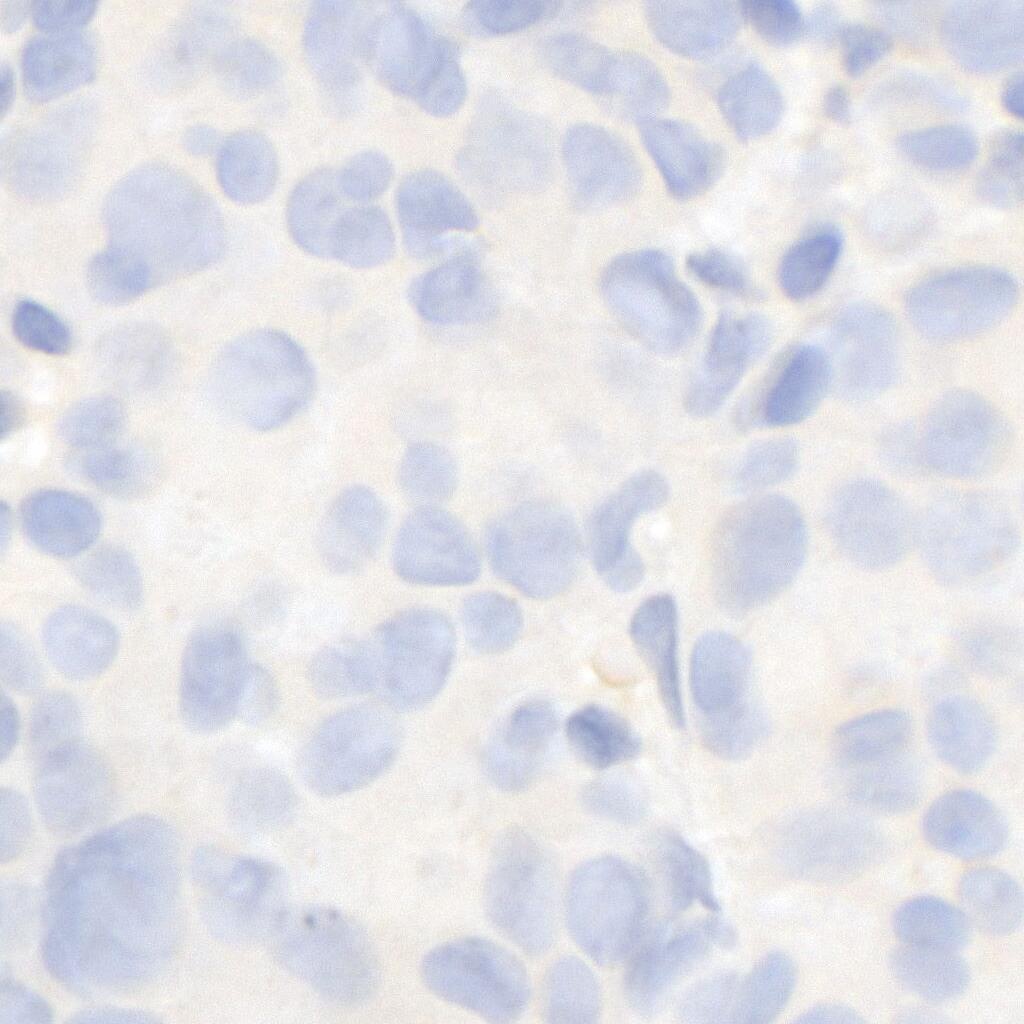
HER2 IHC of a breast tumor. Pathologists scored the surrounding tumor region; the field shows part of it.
The region is negative for HER2 by immunohistochemistry (score 0).